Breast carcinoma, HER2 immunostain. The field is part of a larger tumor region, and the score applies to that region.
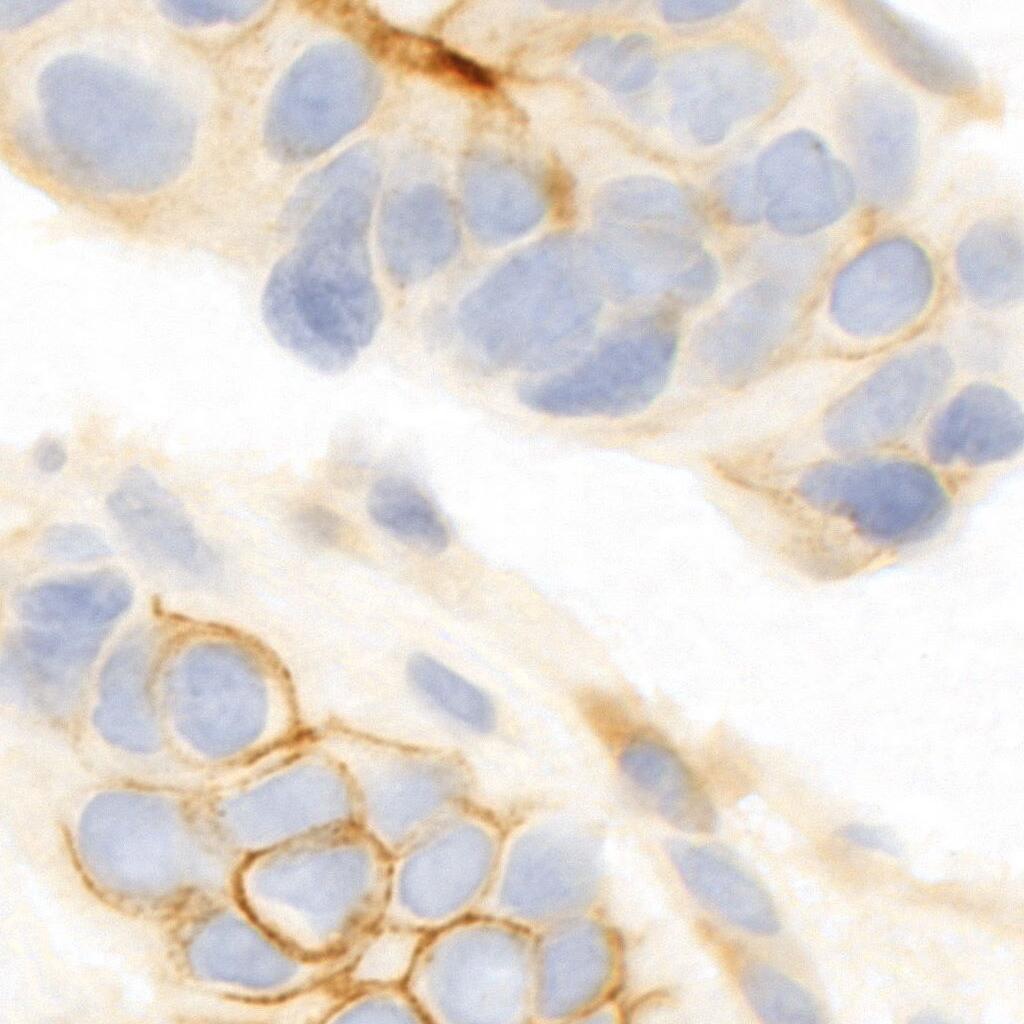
The region scores 1+, which is negative.